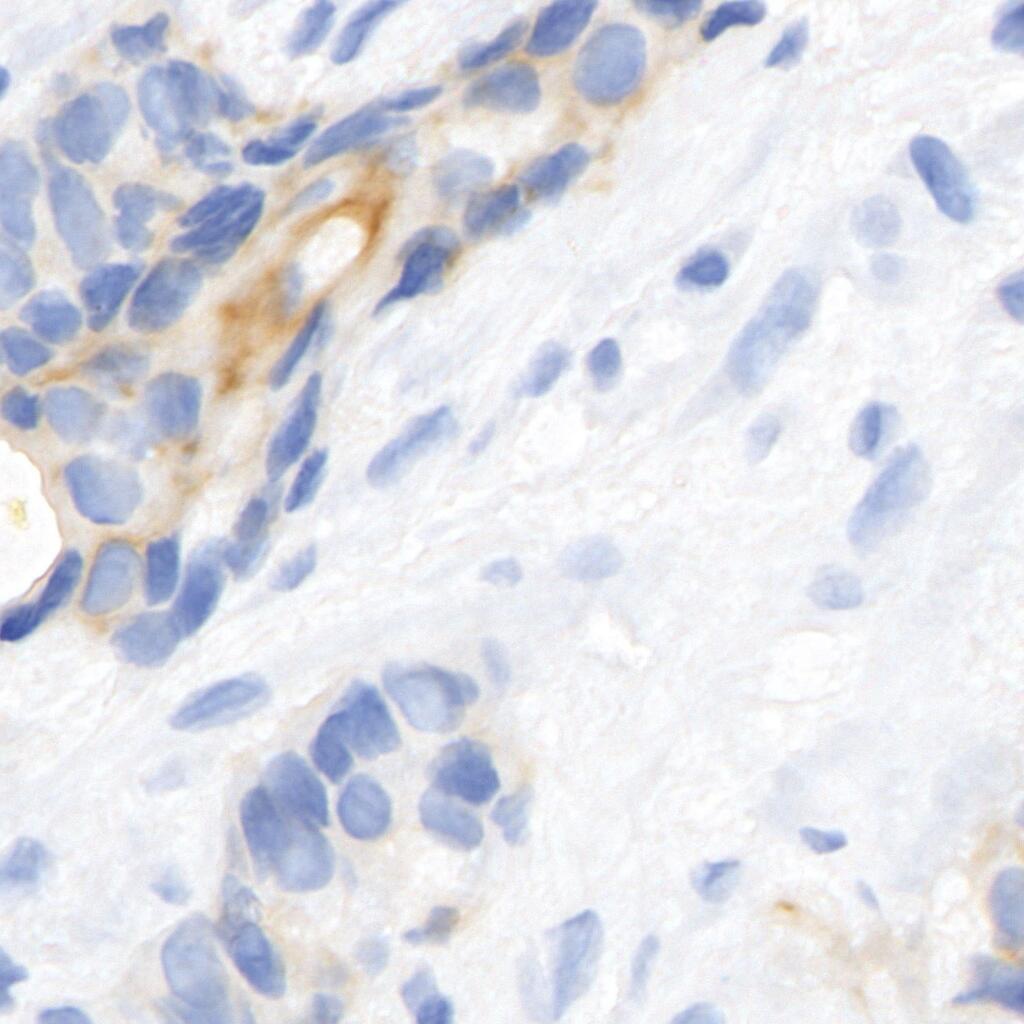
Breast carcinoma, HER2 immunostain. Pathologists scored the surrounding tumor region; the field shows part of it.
HER2 score of the region: 1+
Interpretation: negative